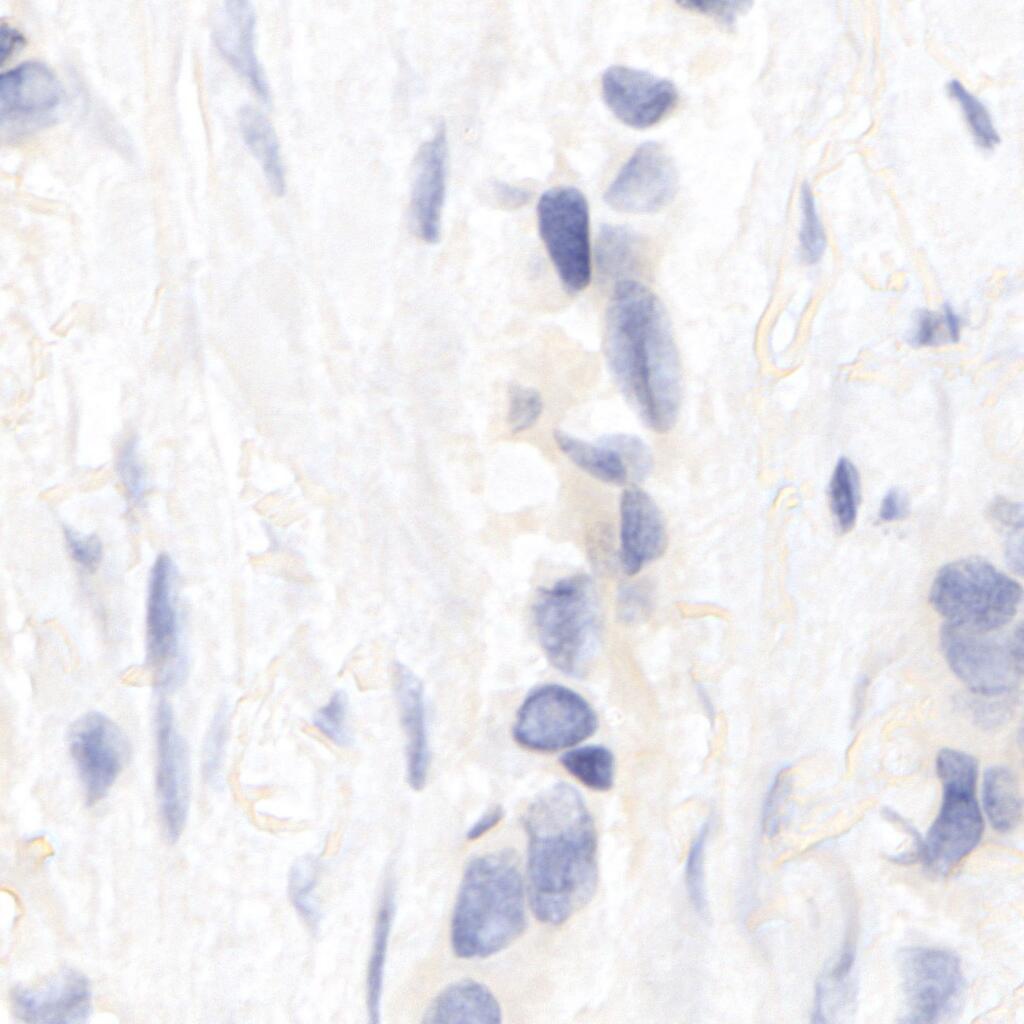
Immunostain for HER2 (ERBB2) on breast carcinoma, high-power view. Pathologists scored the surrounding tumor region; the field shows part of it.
The region scores 0, which is negative.